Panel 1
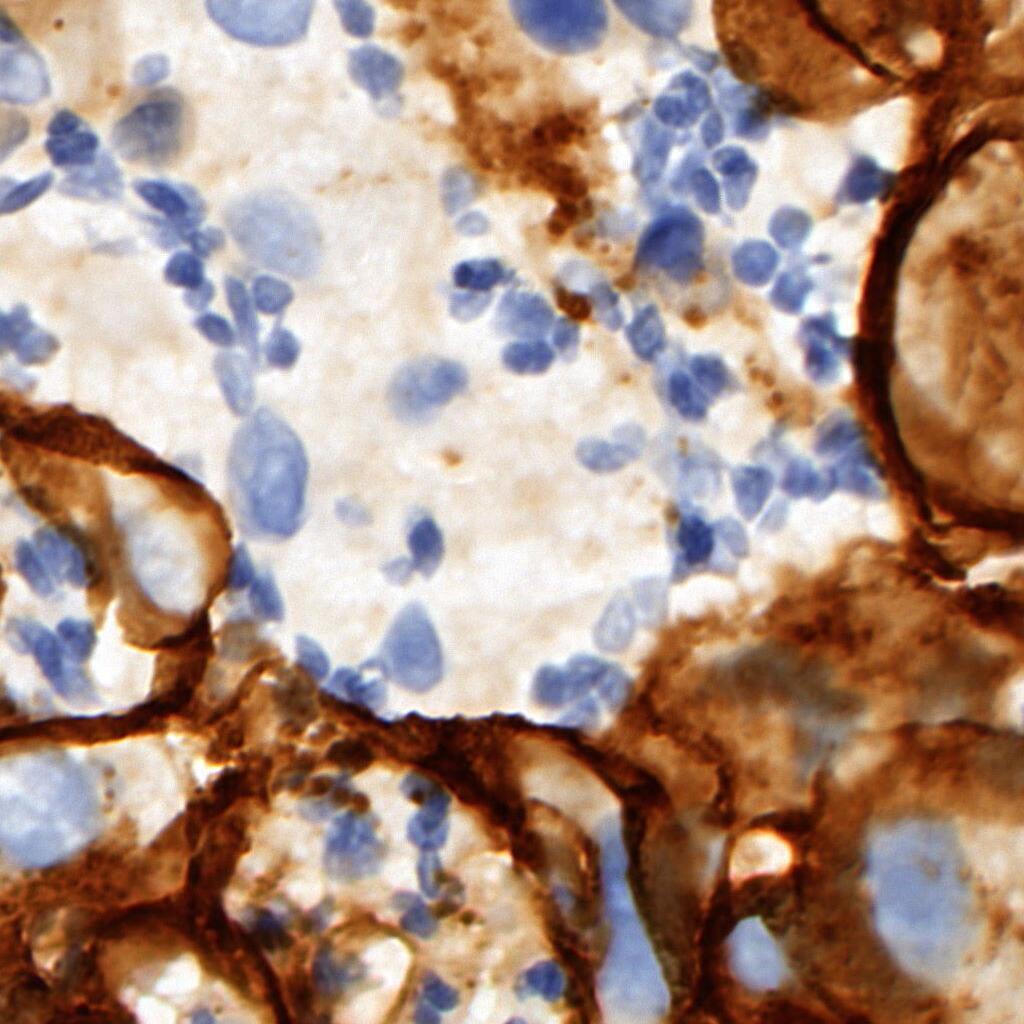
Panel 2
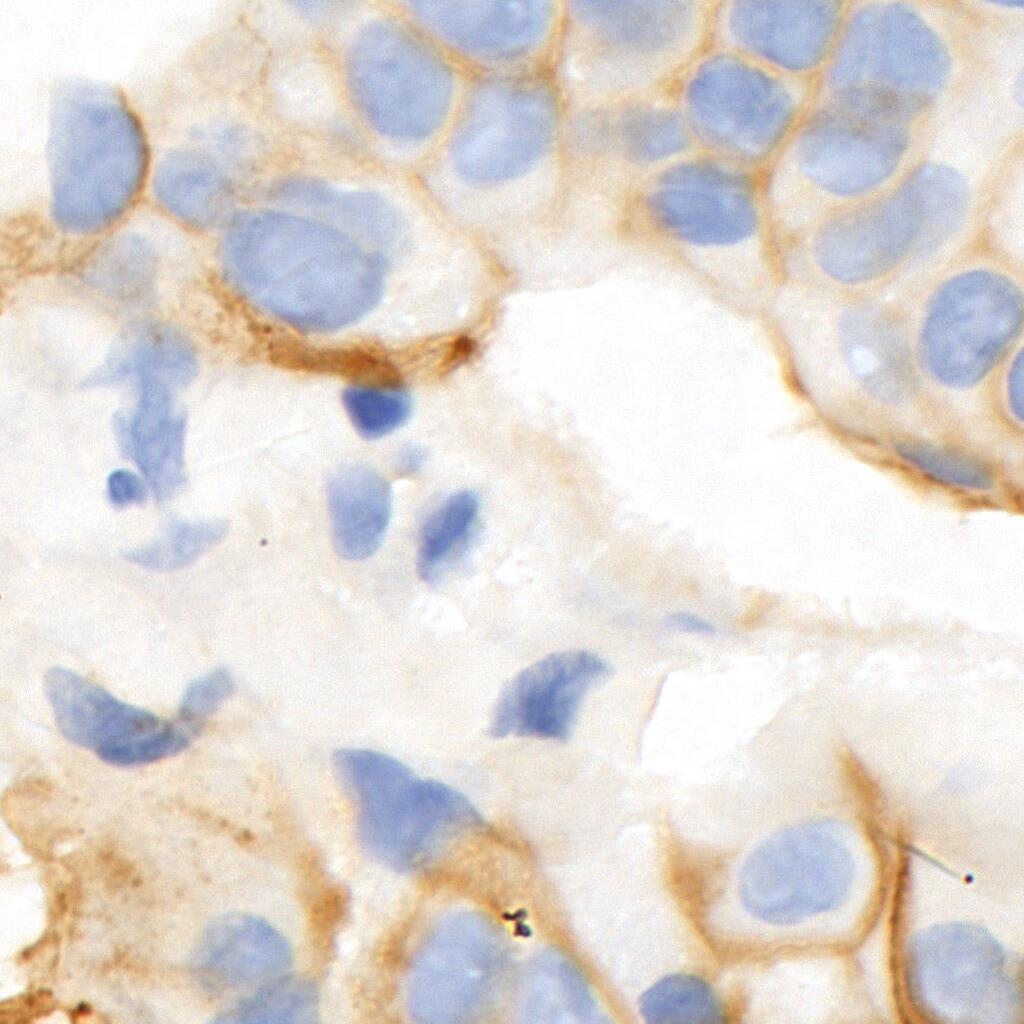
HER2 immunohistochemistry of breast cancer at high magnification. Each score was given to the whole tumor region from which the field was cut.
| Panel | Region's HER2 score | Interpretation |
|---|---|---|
| 1 | 3+ | positive |
| 2 | 2+ | equivocal |